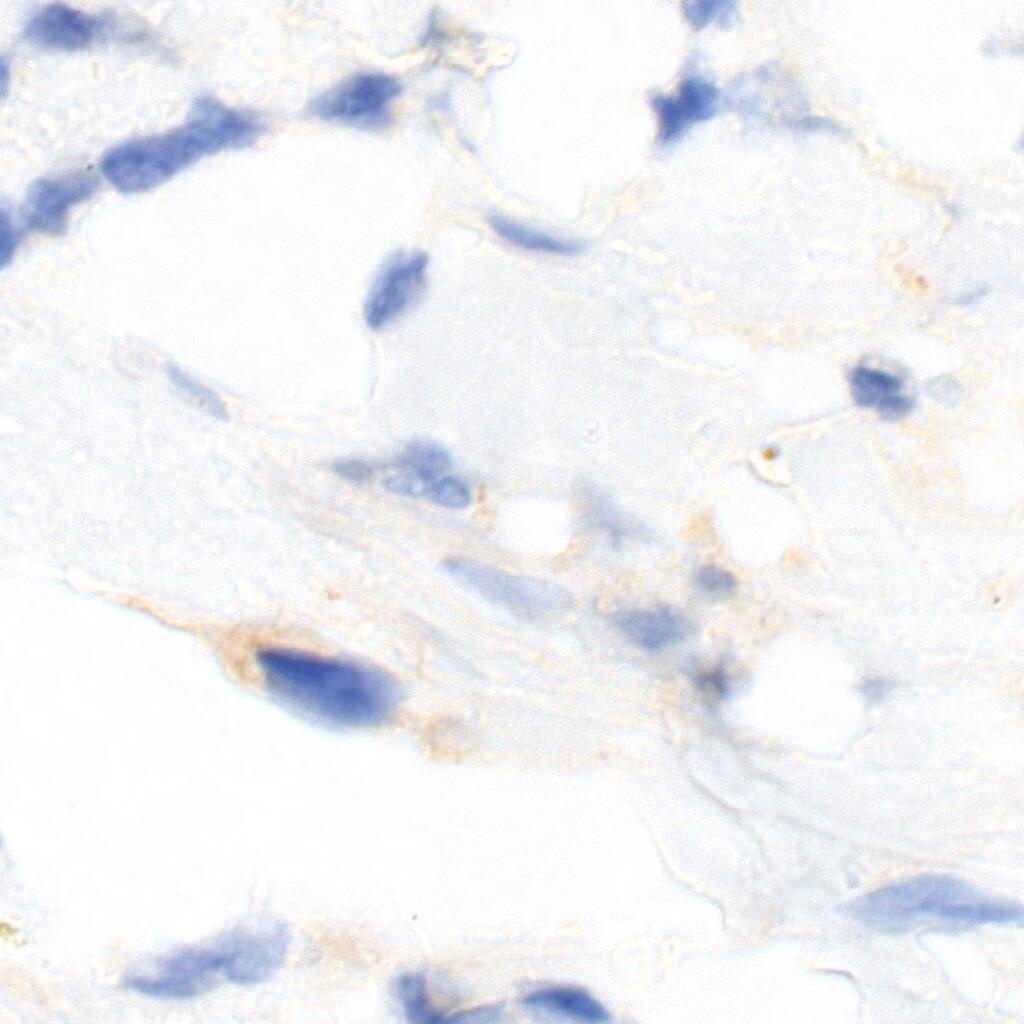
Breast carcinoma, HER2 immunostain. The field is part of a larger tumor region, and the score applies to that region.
The region is negative for HER2 by immunohistochemistry (score 0).